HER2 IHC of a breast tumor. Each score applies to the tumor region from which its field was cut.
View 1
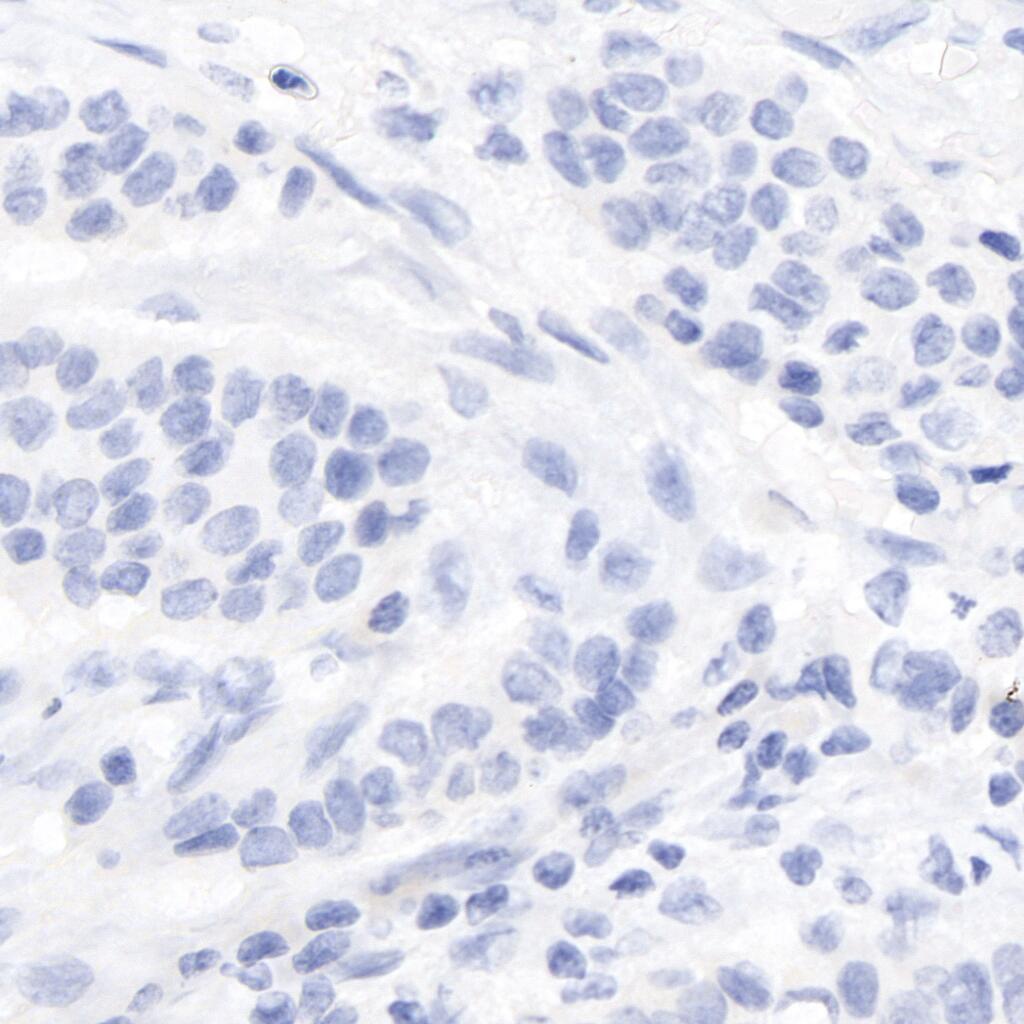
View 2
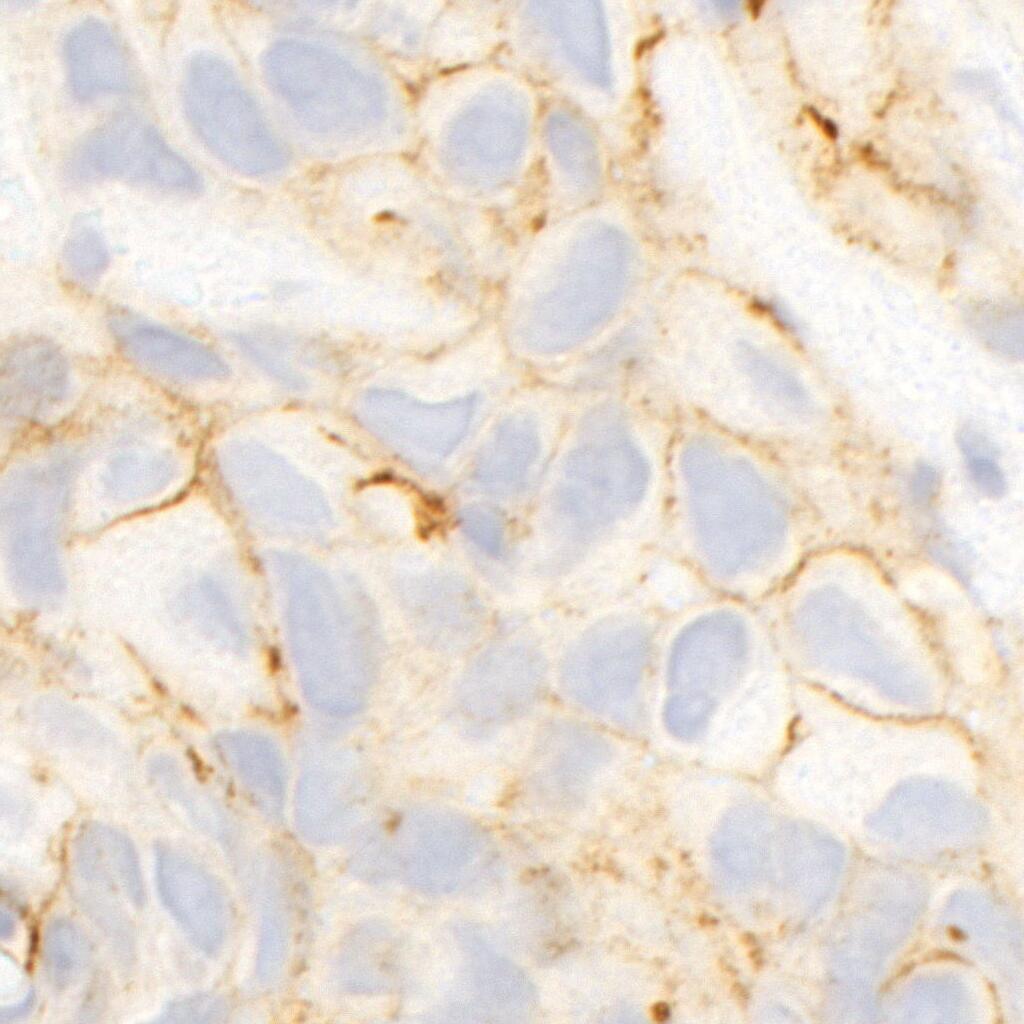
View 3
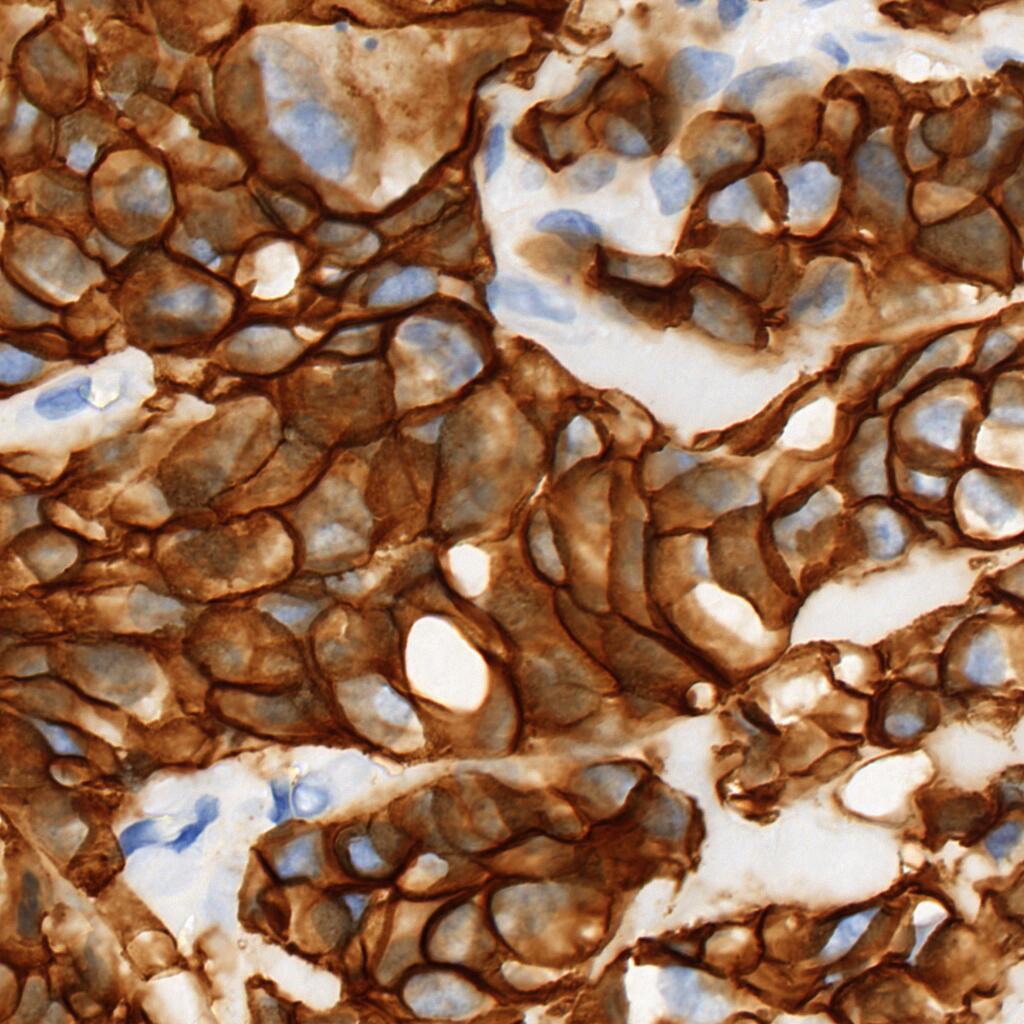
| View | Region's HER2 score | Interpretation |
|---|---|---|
| 1 | 0 | negative |
| 2 | 1+ | negative |
| 3 | 3+ | positive |